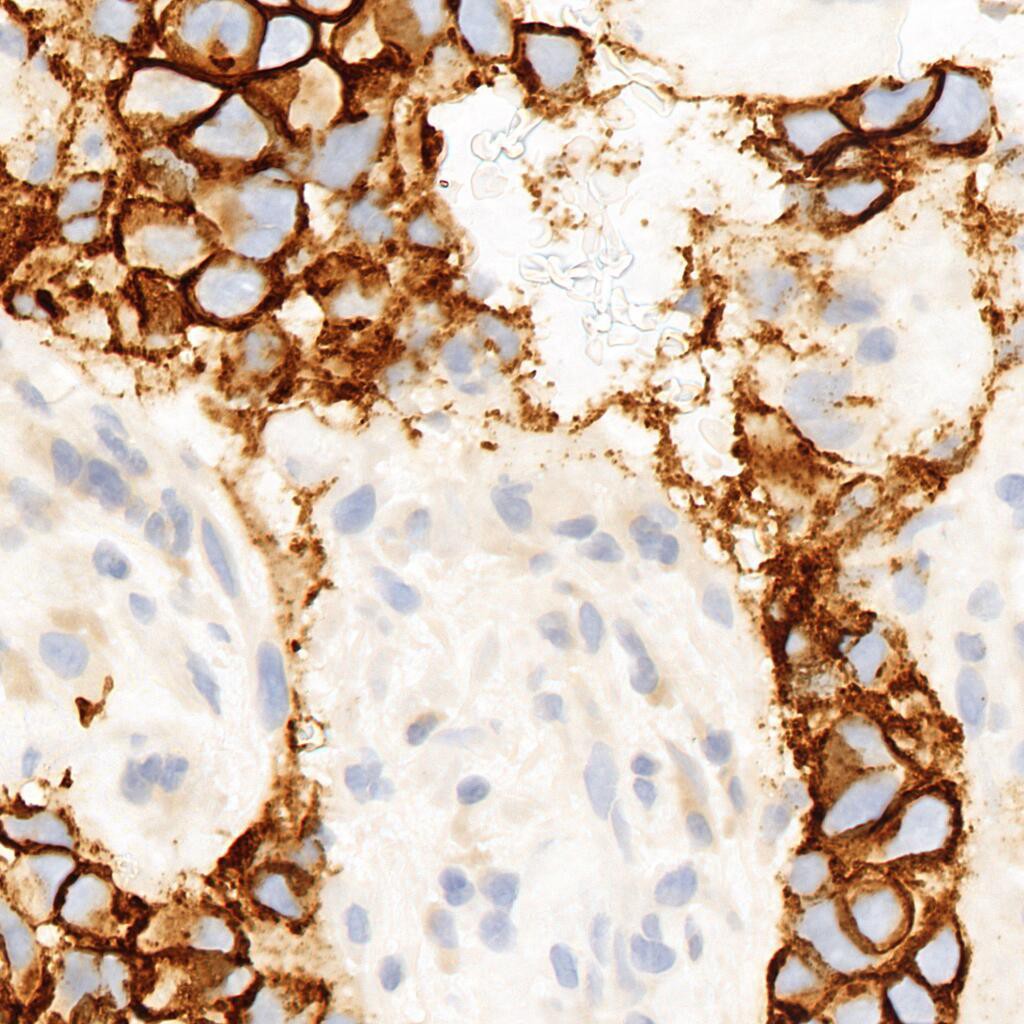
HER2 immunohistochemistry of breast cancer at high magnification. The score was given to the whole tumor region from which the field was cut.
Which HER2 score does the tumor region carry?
The region is positive for HER2 by immunohistochemistry (score 3+).